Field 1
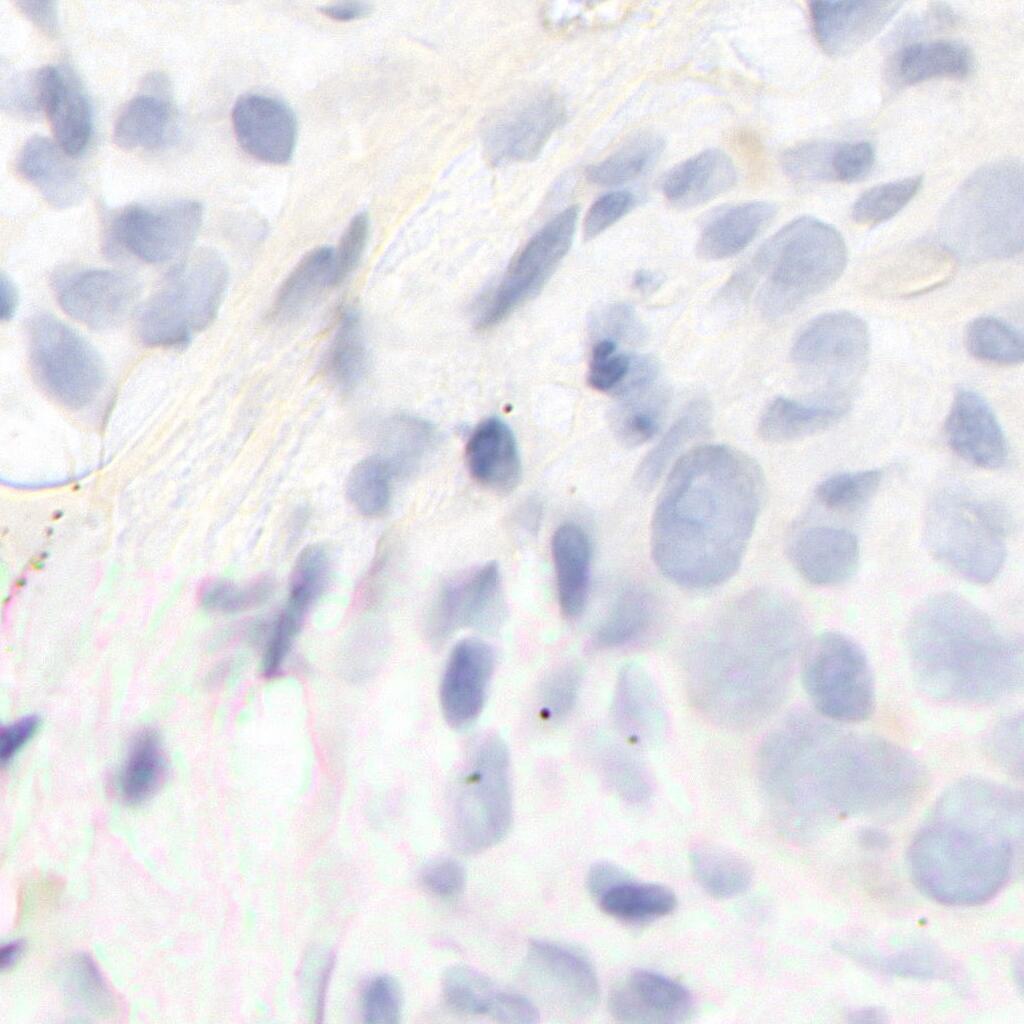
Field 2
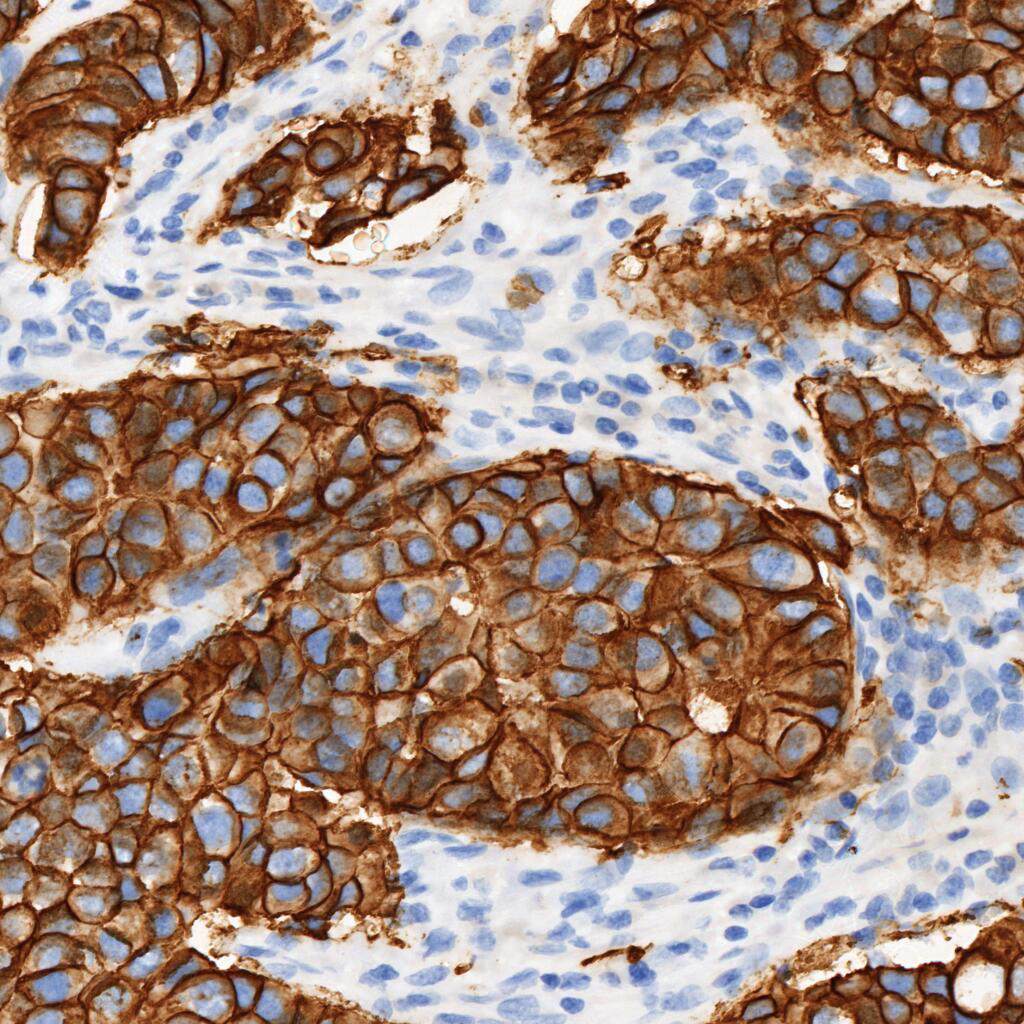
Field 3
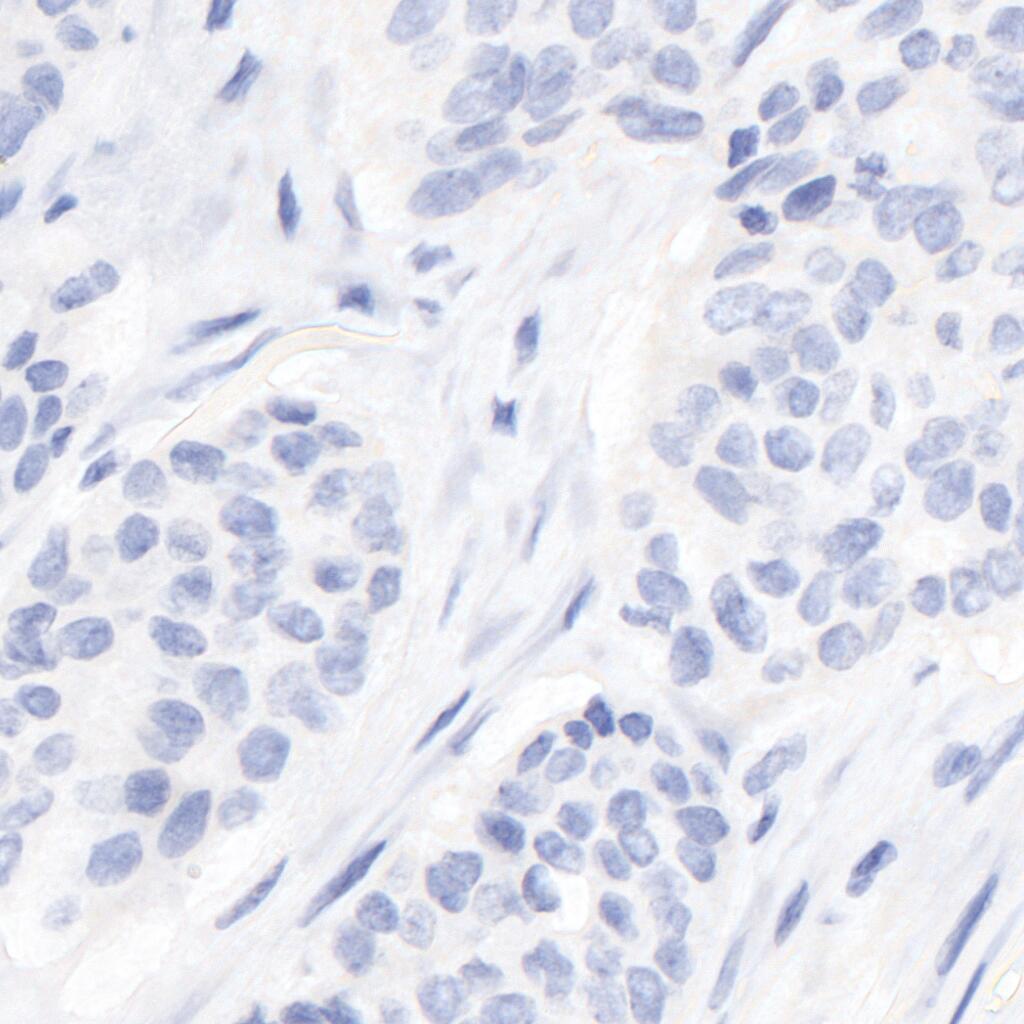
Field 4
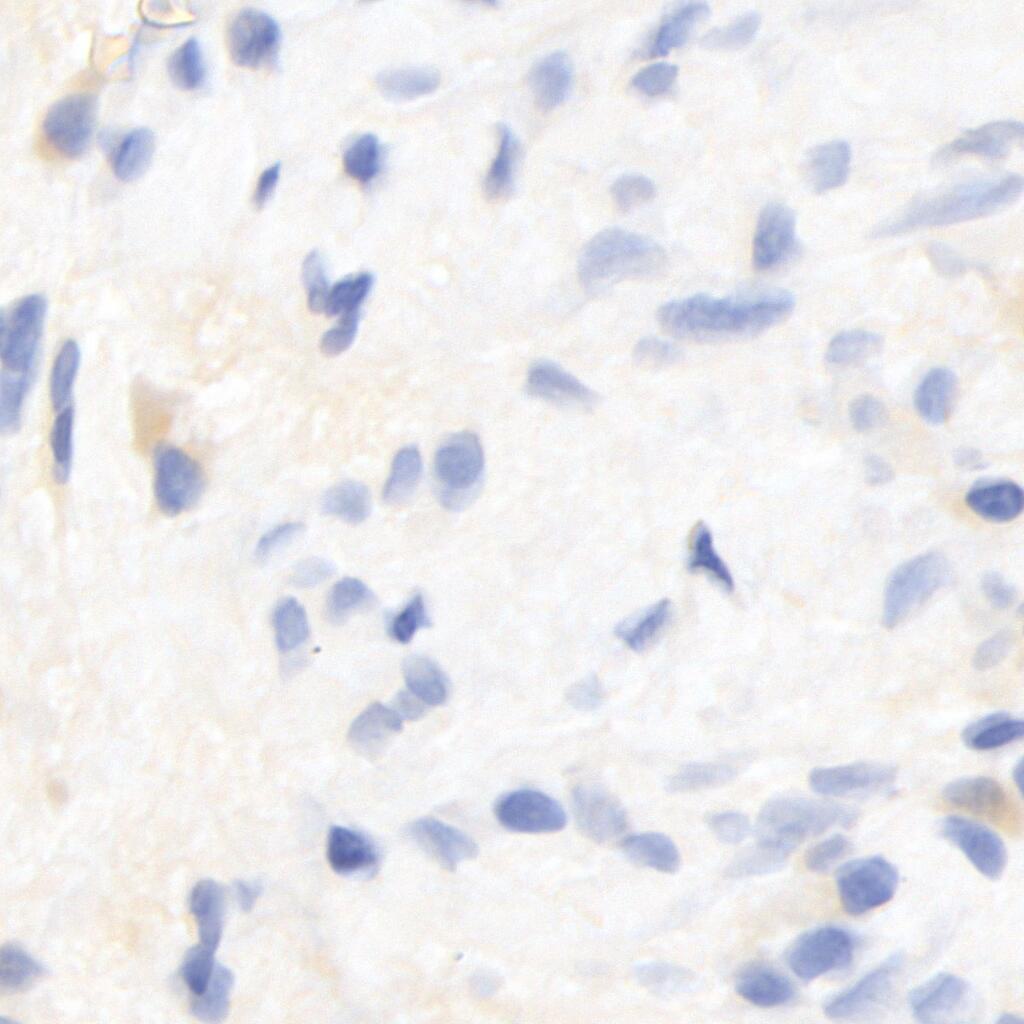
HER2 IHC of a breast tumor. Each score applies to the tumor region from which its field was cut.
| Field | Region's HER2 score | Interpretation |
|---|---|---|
| 1 | 0 | negative |
| 2 | 3+ | positive |
| 3 | 0 | negative |
| 4 | 0 | negative |